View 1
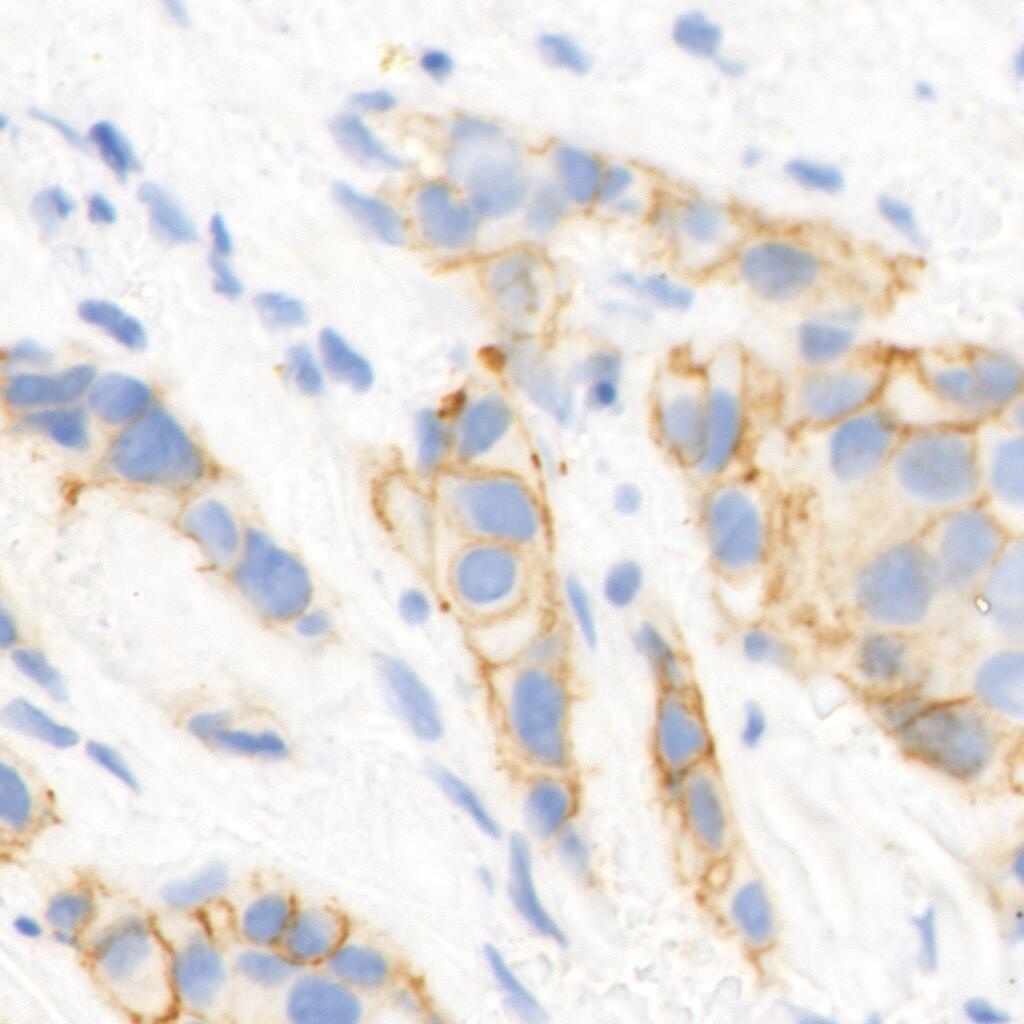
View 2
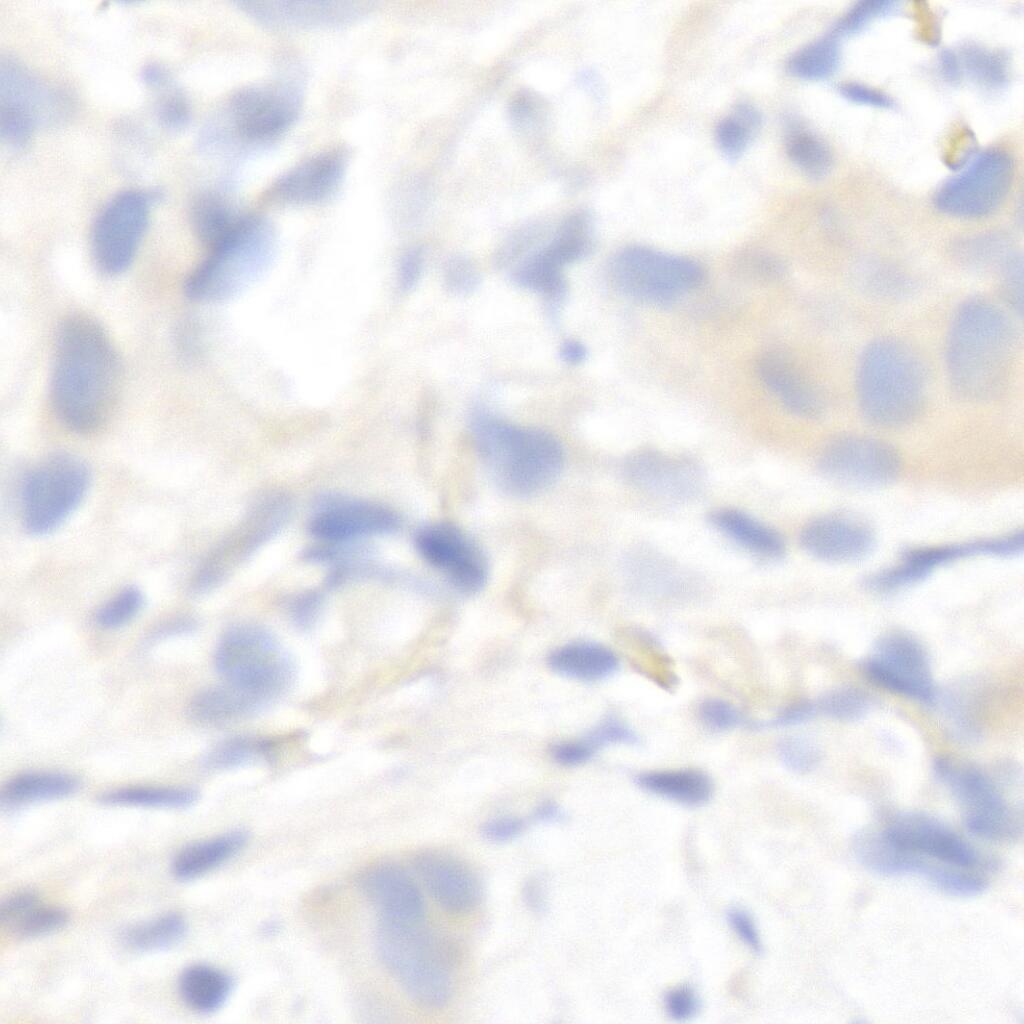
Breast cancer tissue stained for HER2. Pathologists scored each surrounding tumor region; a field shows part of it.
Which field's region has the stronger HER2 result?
The region of View 1 (2+) scores higher than the region of View 2 (0).
View 1: equivocal.
View 2: negative.